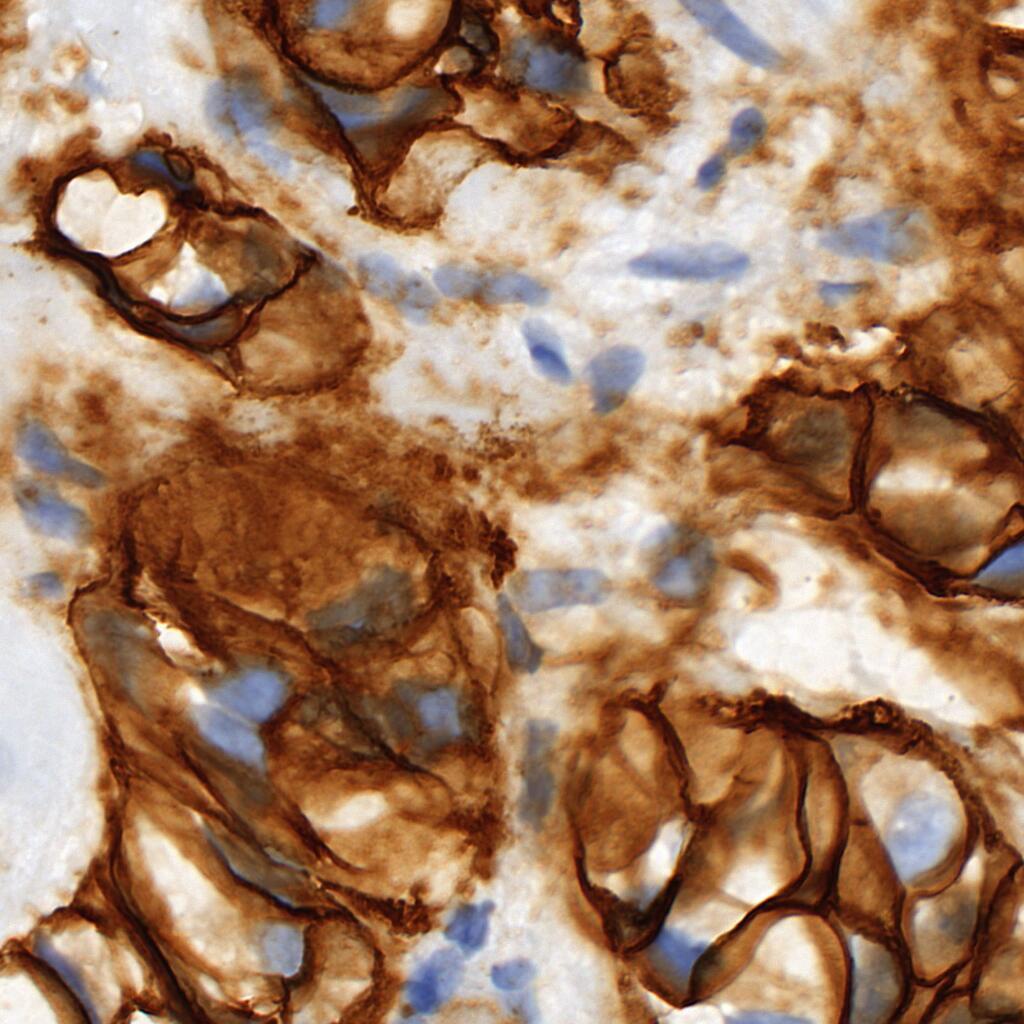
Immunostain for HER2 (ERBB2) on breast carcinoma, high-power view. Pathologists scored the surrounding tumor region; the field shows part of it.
Region's HER2 IHC score: 3+
Interpretation: positive